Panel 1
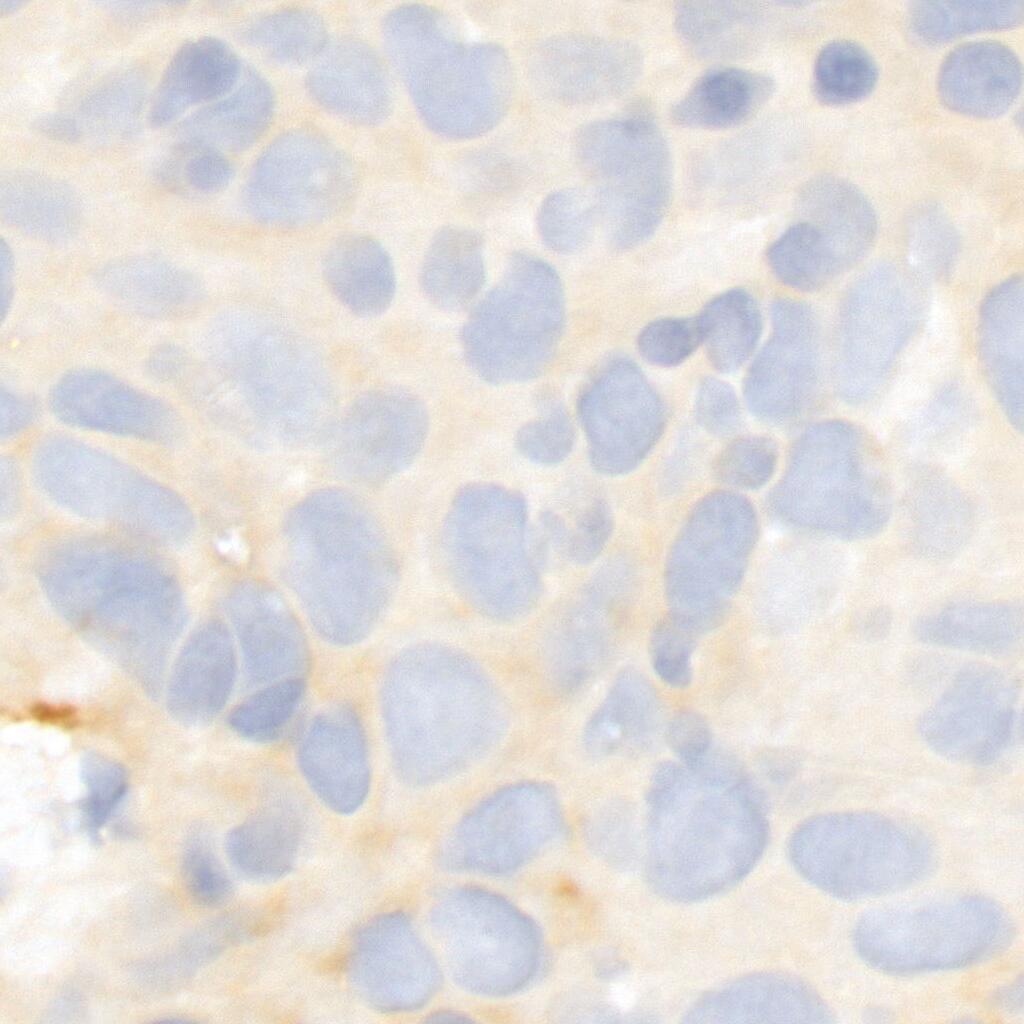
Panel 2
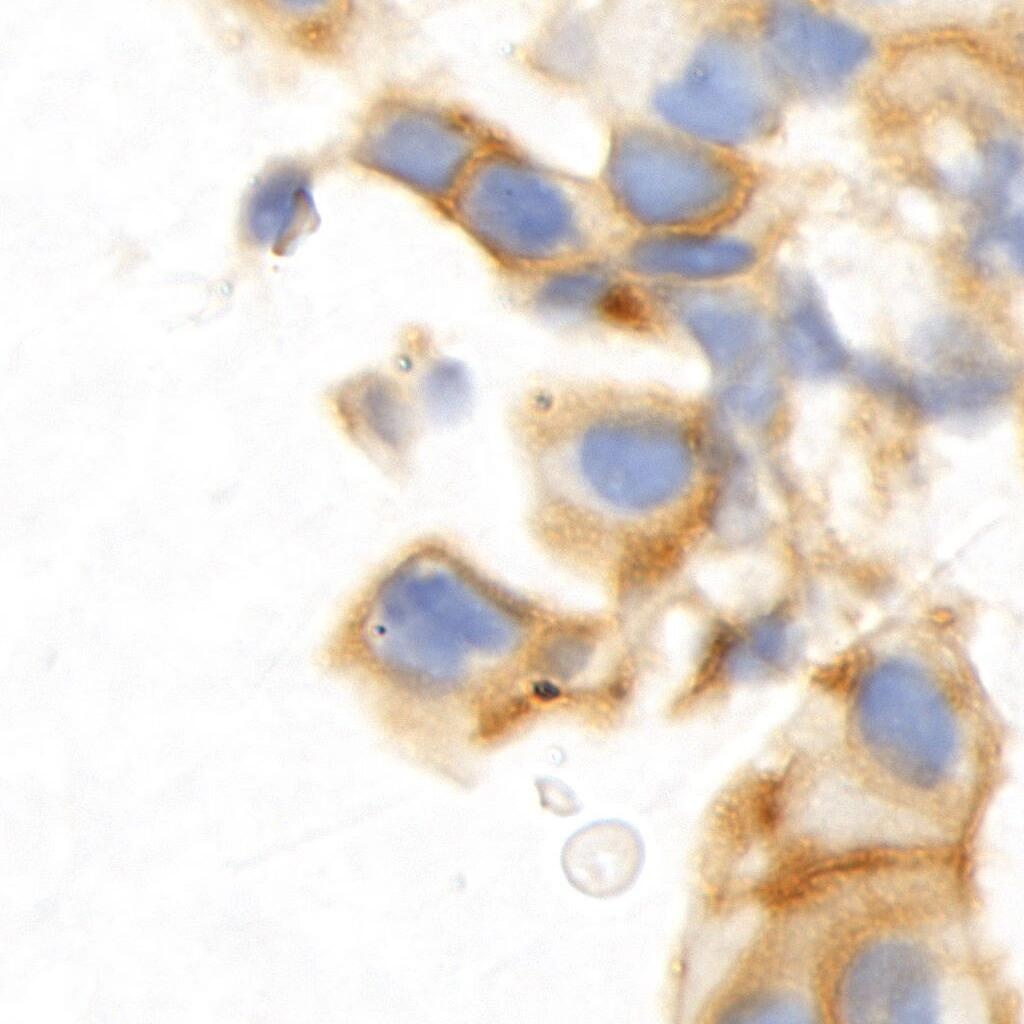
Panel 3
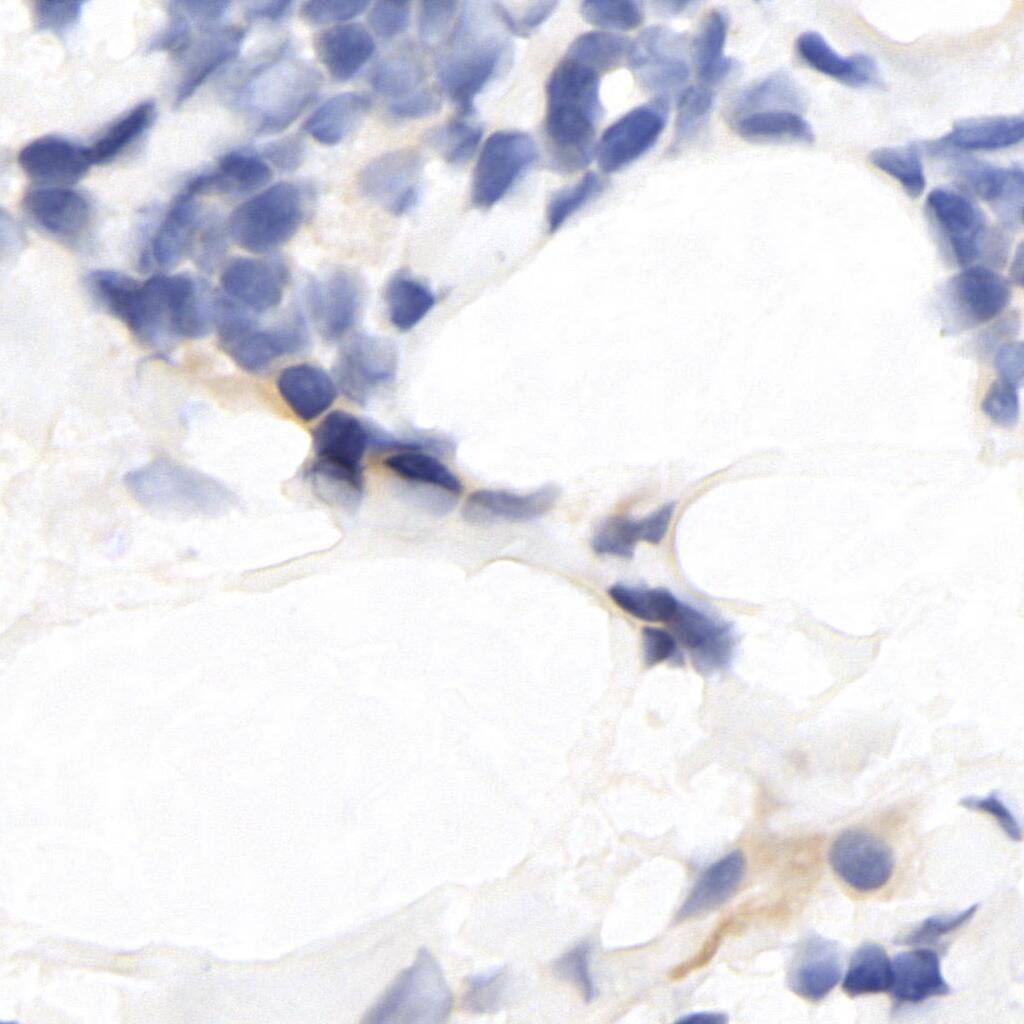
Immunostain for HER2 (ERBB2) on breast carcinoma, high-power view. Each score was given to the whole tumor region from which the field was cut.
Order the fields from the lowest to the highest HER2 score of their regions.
Panel 3 (0), Panel 1 (1+), Panel 2 (2+).
Panel 1: negative.
Panel 2: equivocal.
Panel 3: negative.